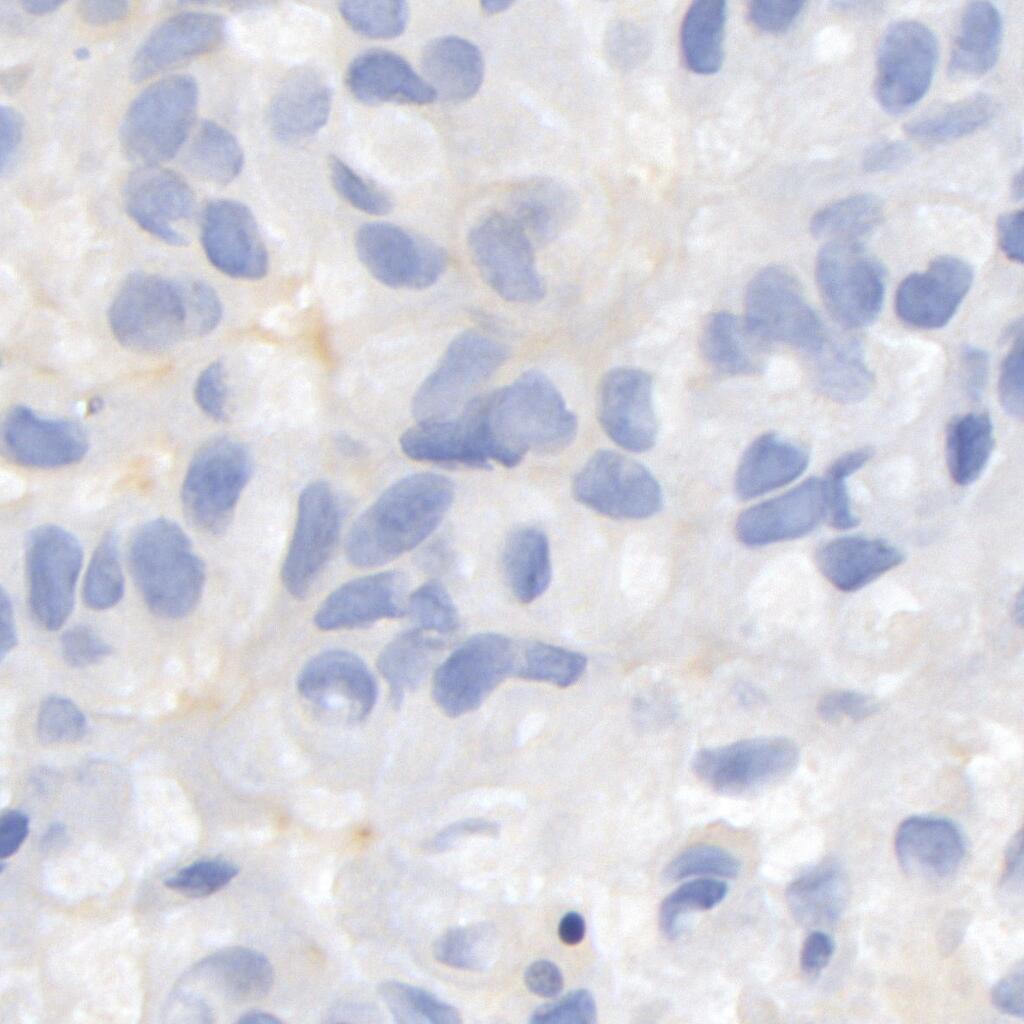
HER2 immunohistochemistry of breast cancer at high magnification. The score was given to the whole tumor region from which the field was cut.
HER2 score of the region: 0
Interpretation: negative